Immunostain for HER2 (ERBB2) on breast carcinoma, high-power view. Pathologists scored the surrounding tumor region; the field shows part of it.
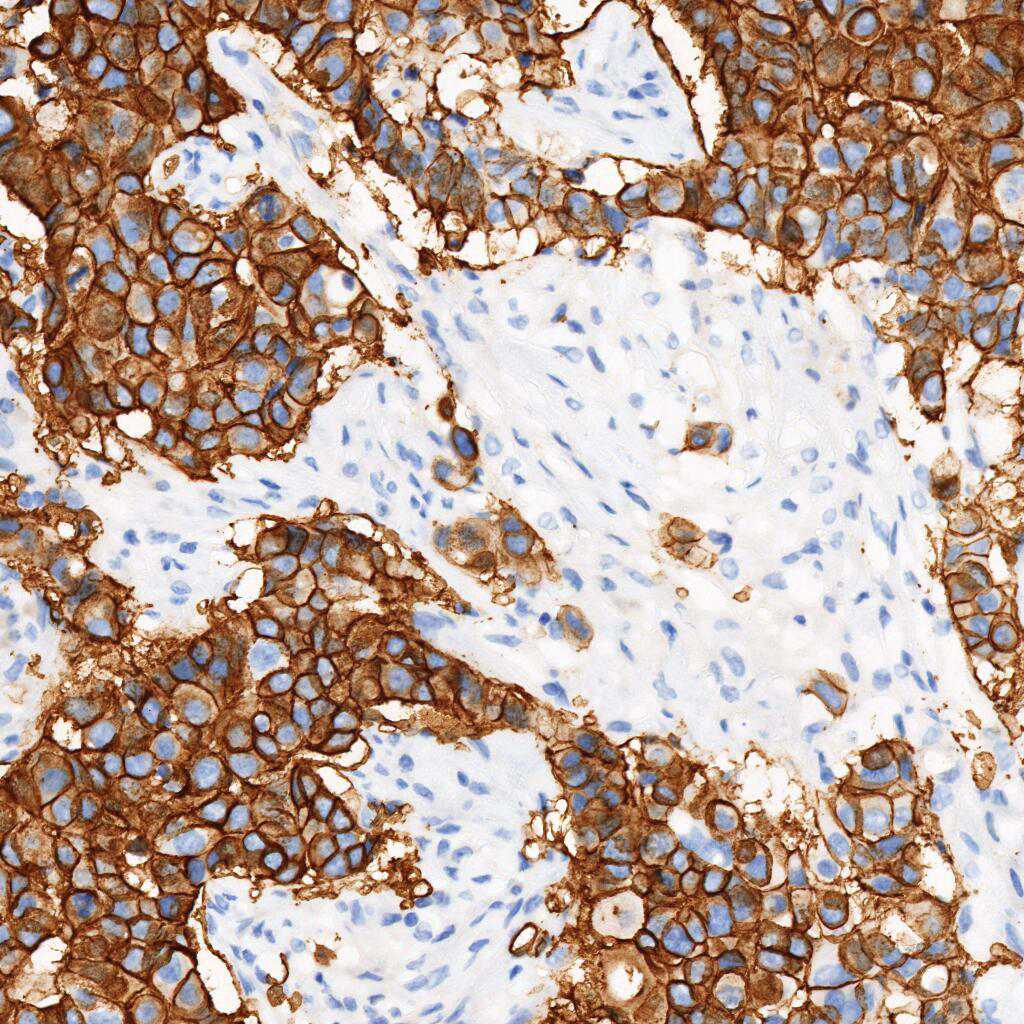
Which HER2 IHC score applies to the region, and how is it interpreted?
The region is positive for HER2 by immunohistochemistry (score 3+).